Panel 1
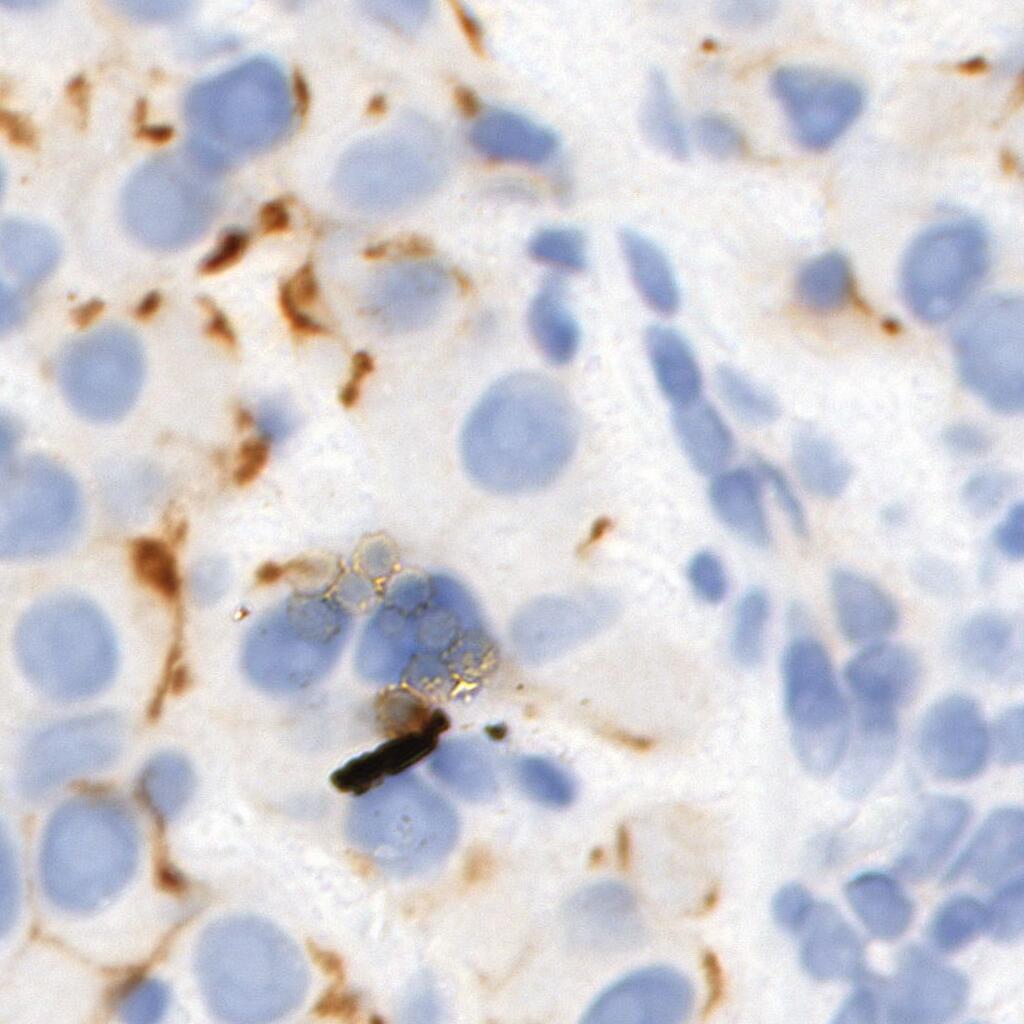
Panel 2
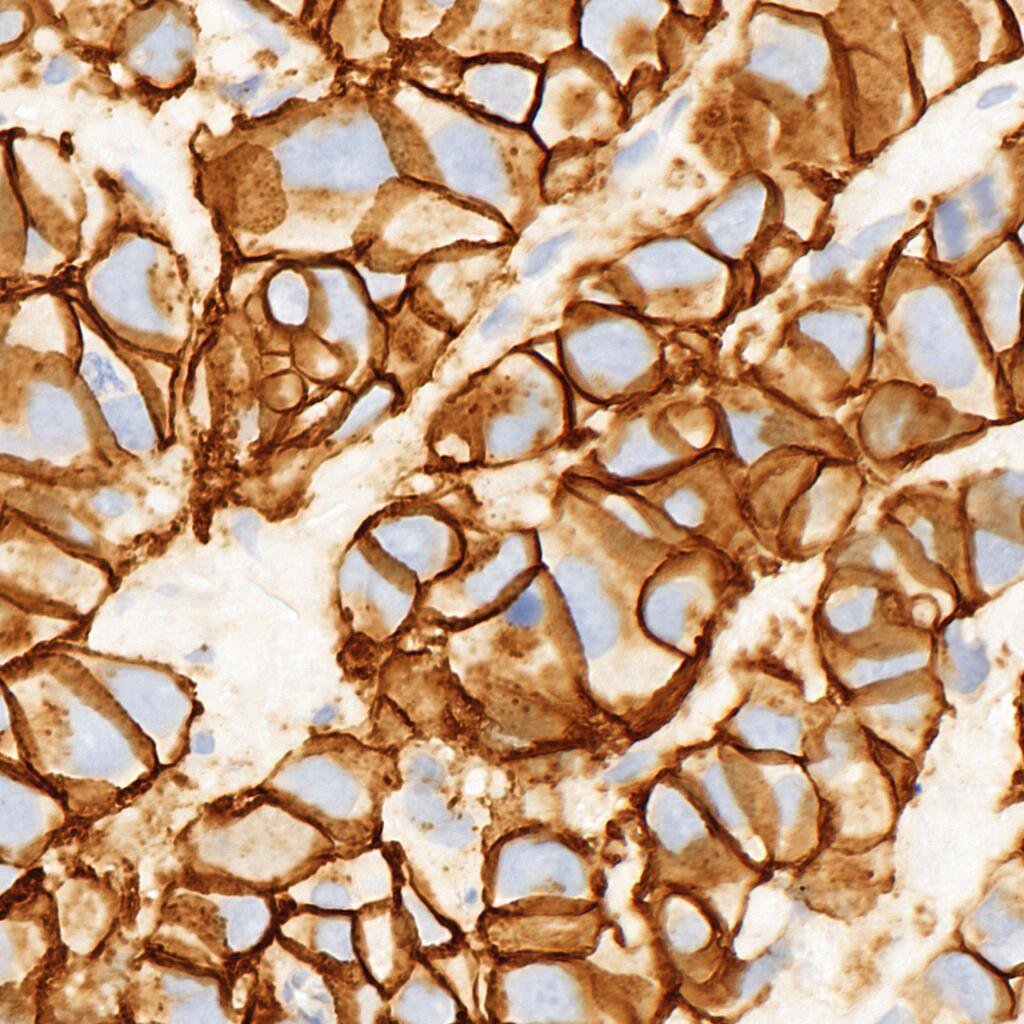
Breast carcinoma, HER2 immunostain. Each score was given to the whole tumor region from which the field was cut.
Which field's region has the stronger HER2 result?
The region of Panel 2 (3+) scores higher than the region of Panel 1 (1+).
Panel 1: negative.
Panel 2: positive.